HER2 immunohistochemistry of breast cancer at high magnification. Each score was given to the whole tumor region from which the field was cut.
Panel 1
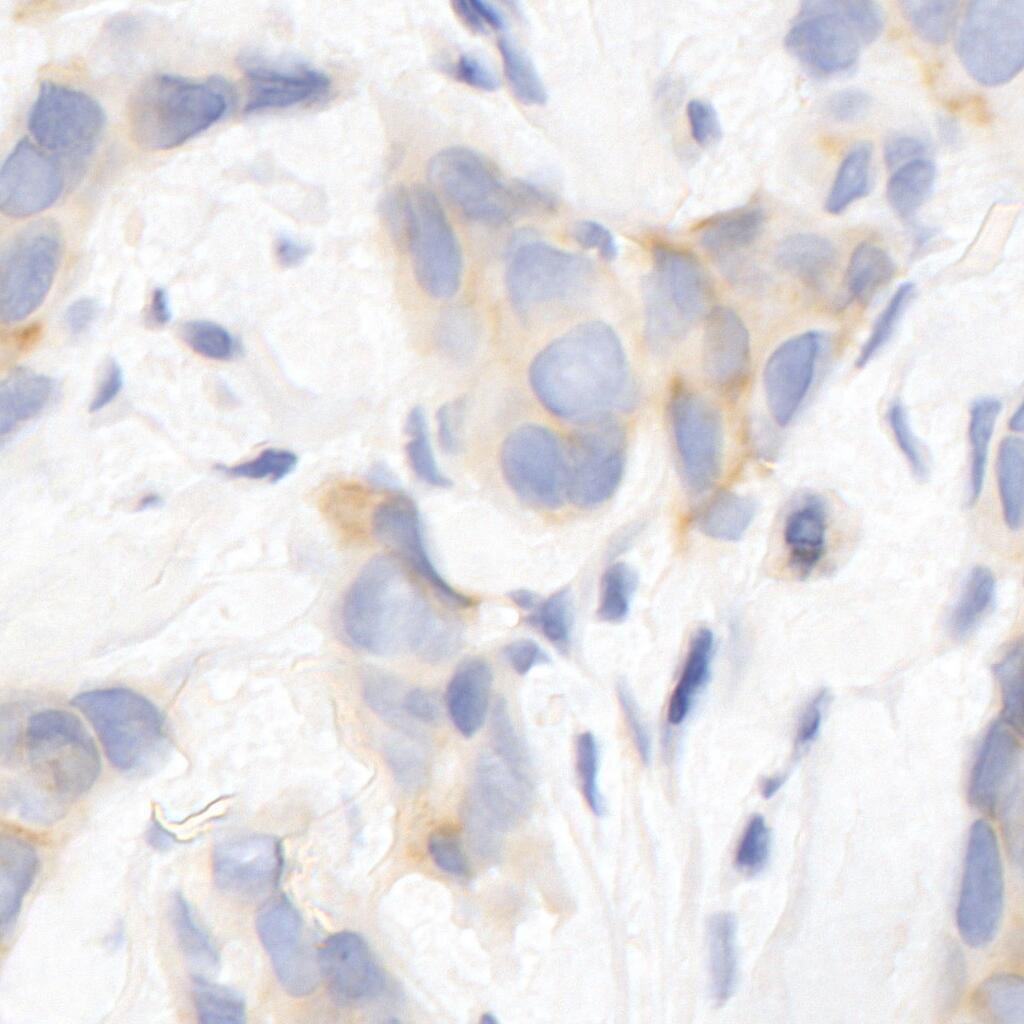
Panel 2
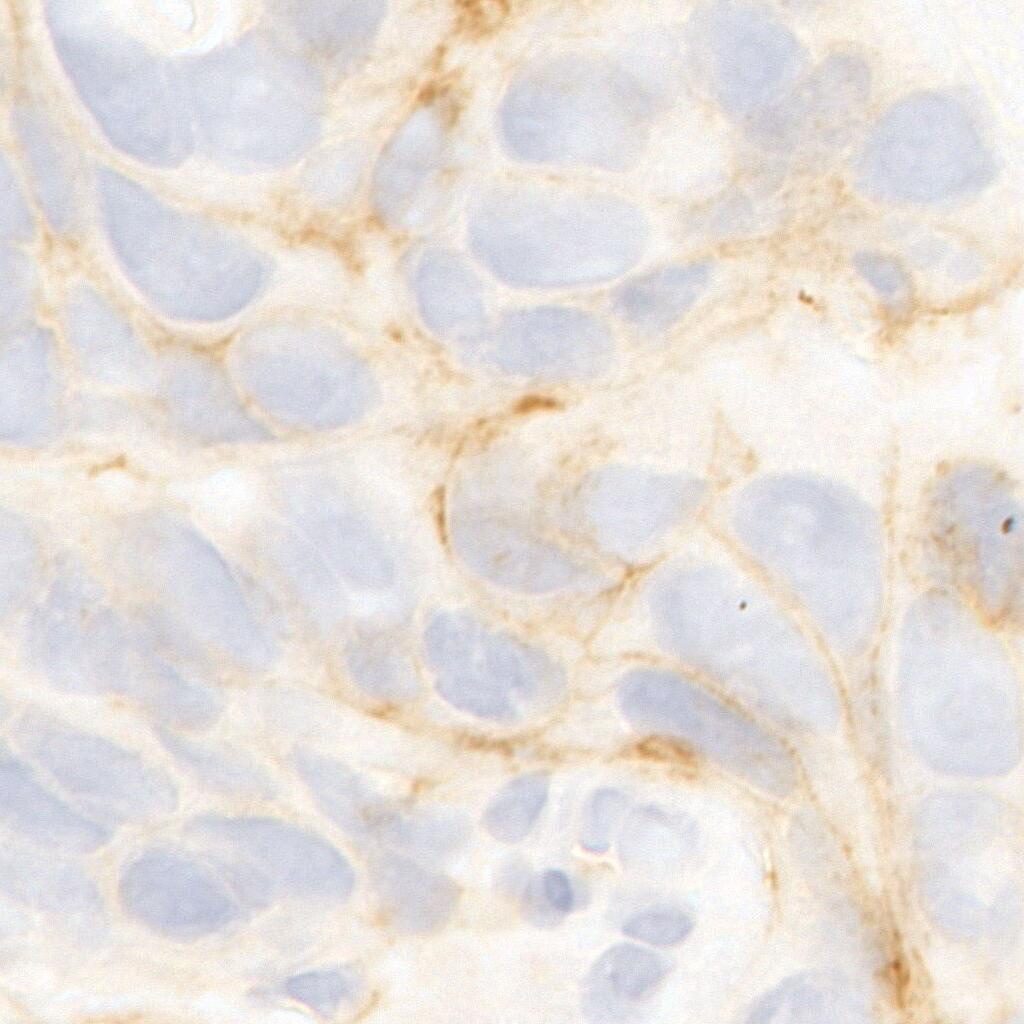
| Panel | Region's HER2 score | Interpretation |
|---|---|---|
| 1 | 1+ | negative |
| 2 | 1+ | negative |